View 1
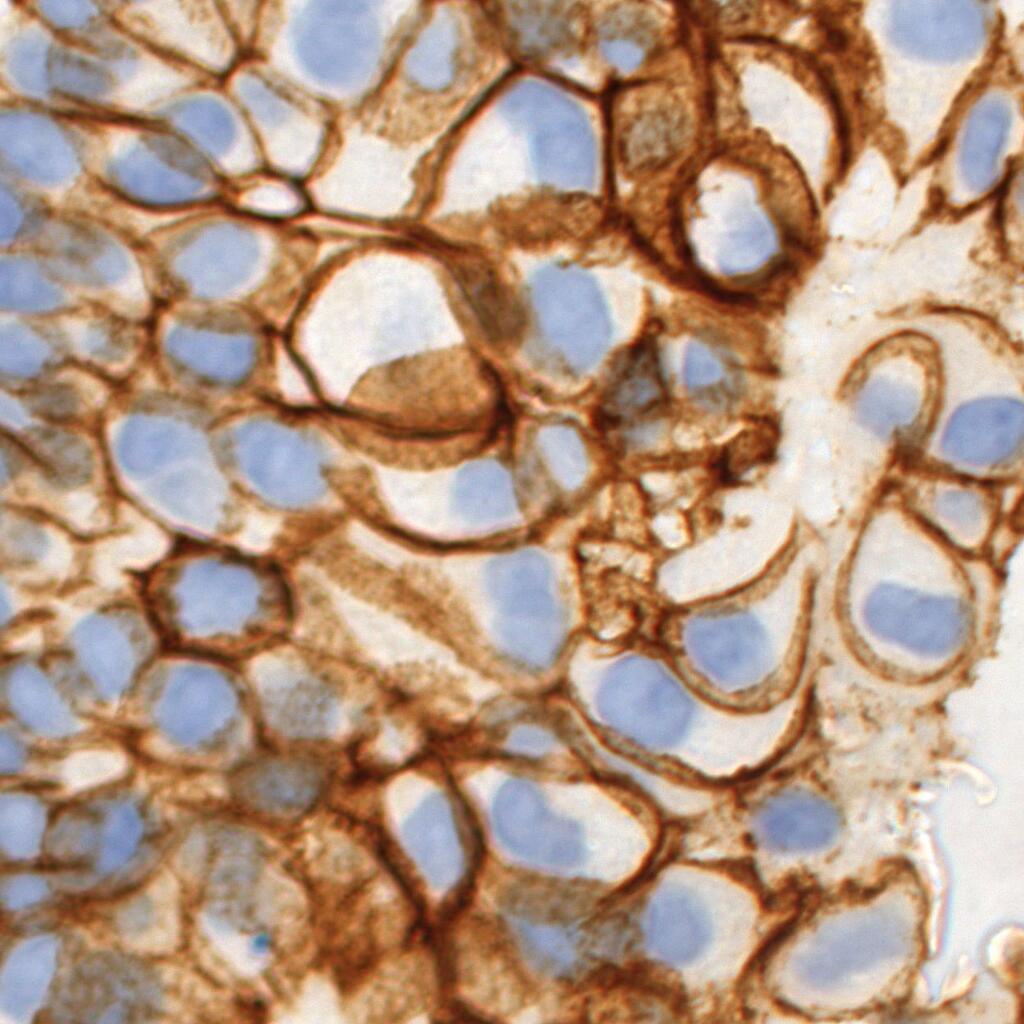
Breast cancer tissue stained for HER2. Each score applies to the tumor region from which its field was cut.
{"region_her2_score": "3+", "interpretation": "positive"}
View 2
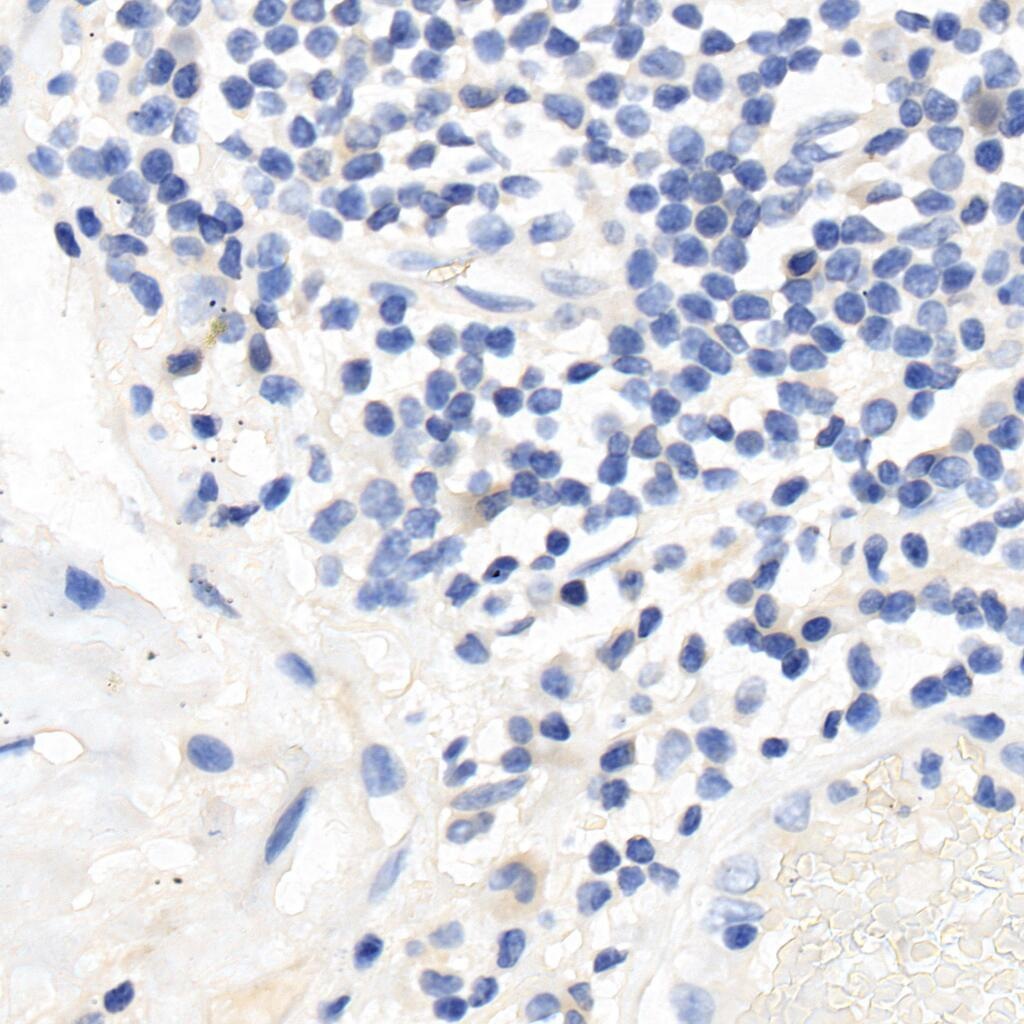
{"region_her2_ihc_score": "0", "interpretation": "negative"}
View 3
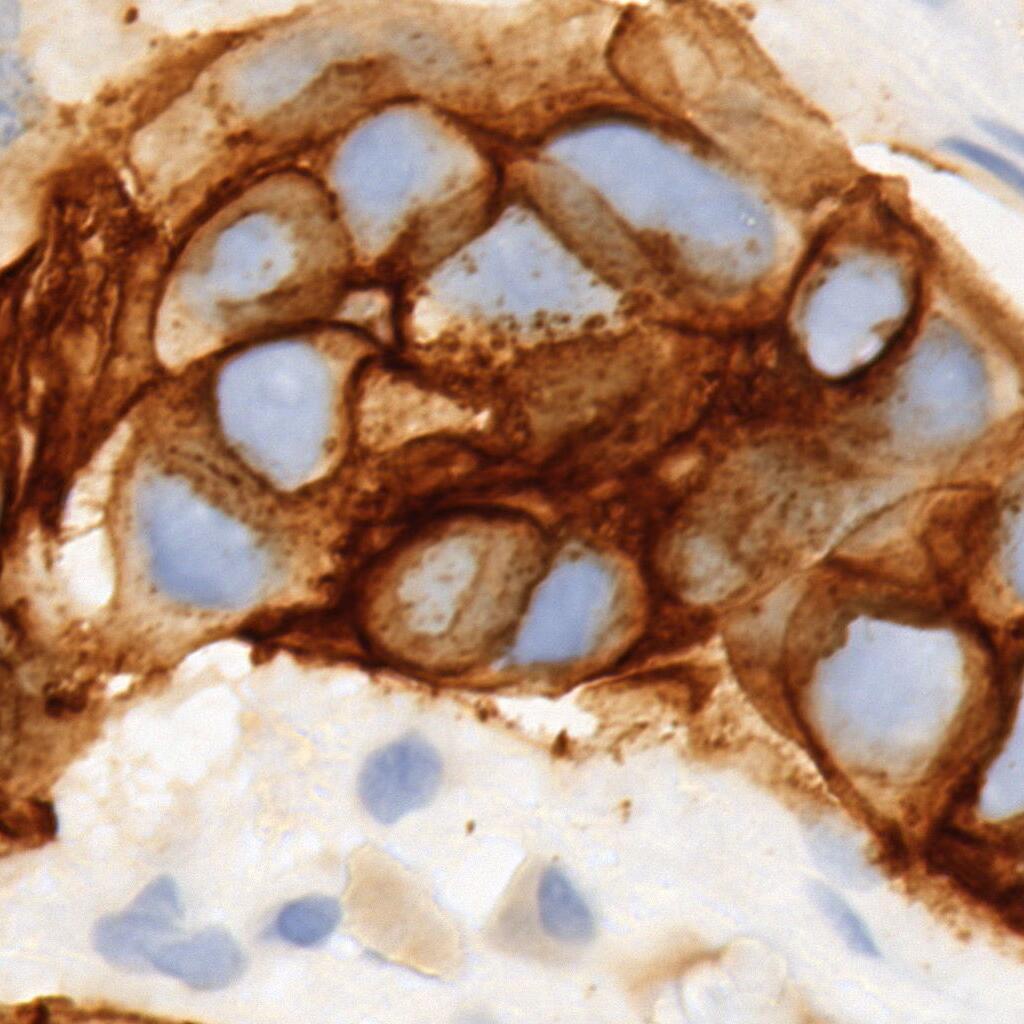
{"region_her2_ihc_score": "3+", "interpretation": "positive"}
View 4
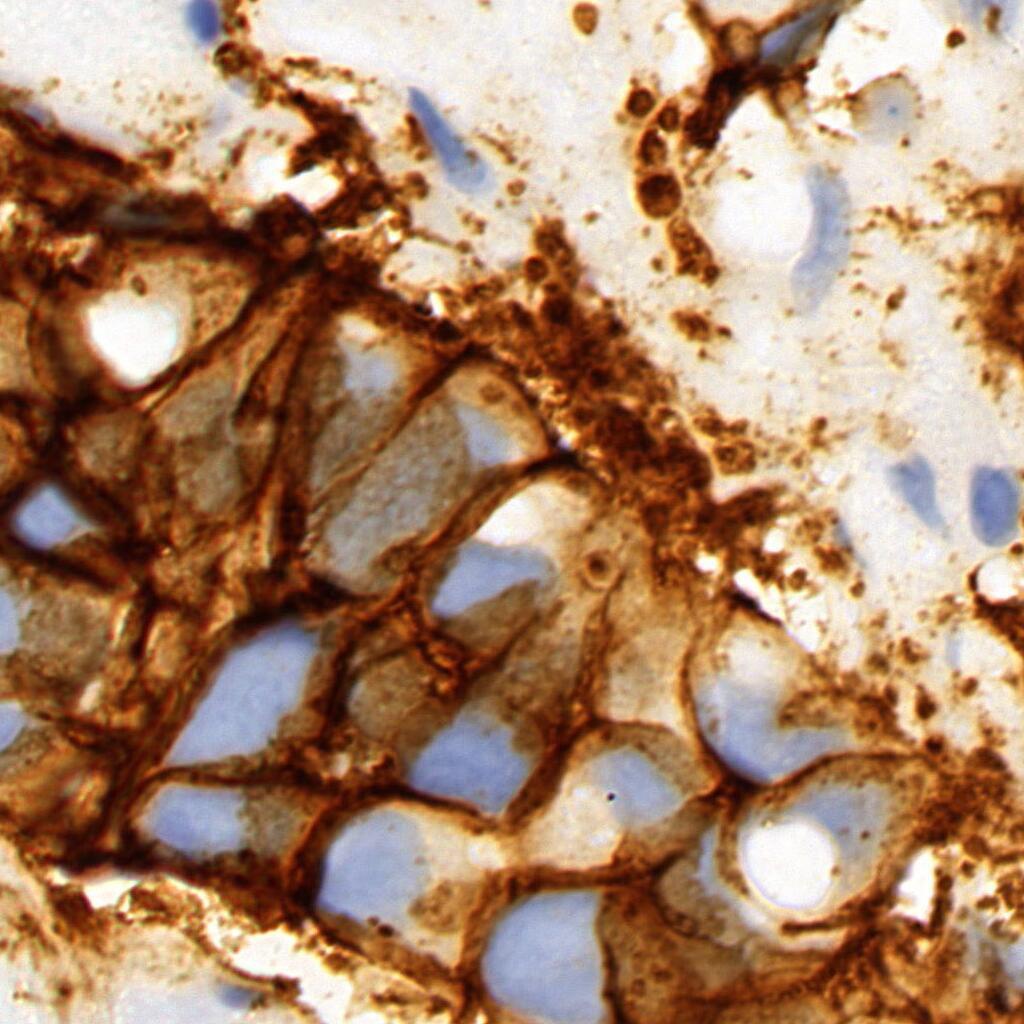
{"region_her2_score": "3+", "interpretation": "positive"}